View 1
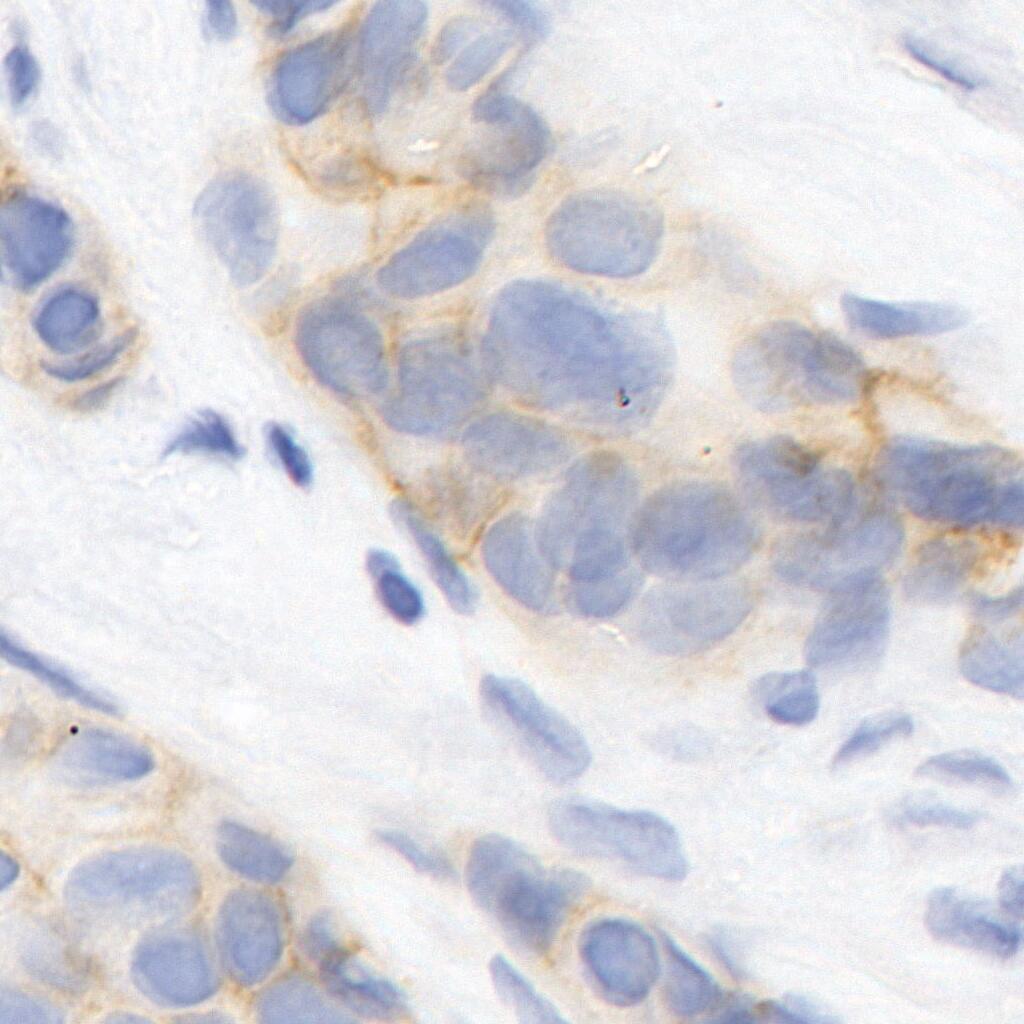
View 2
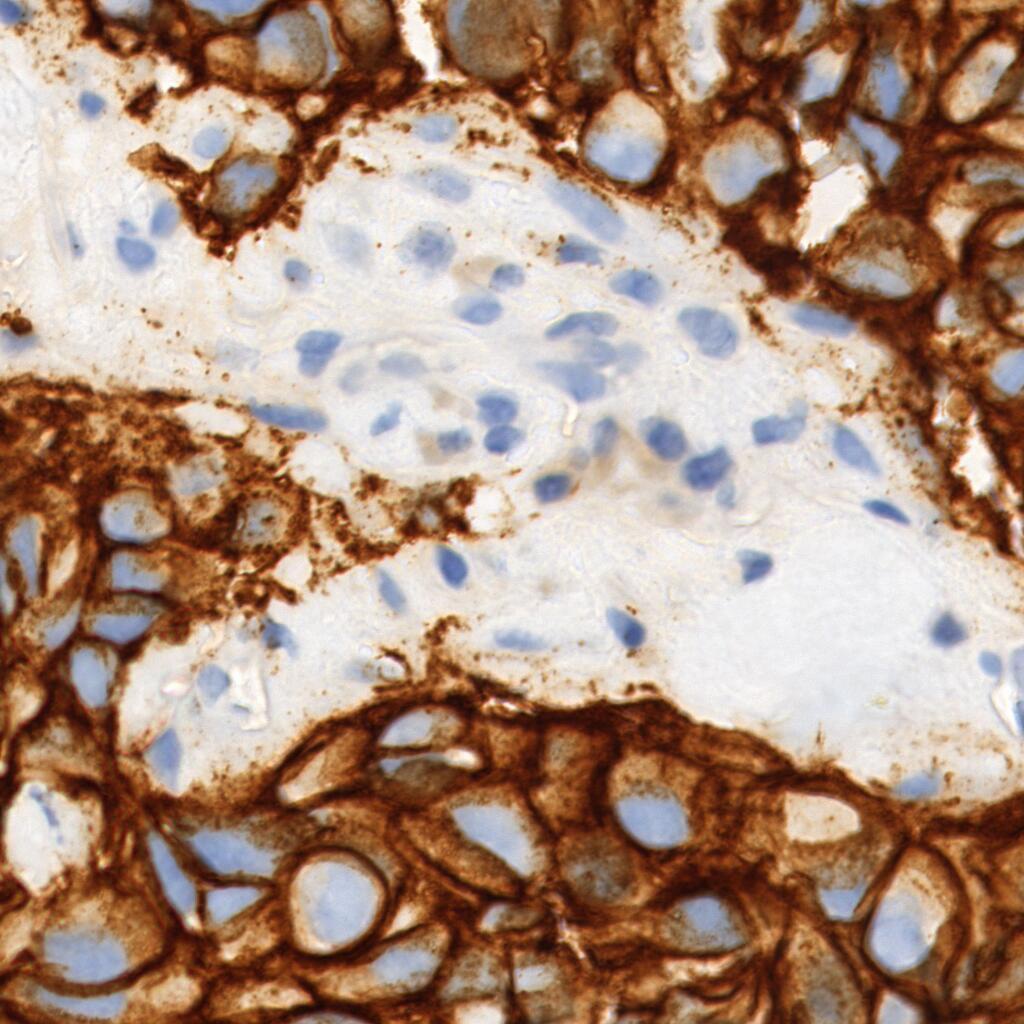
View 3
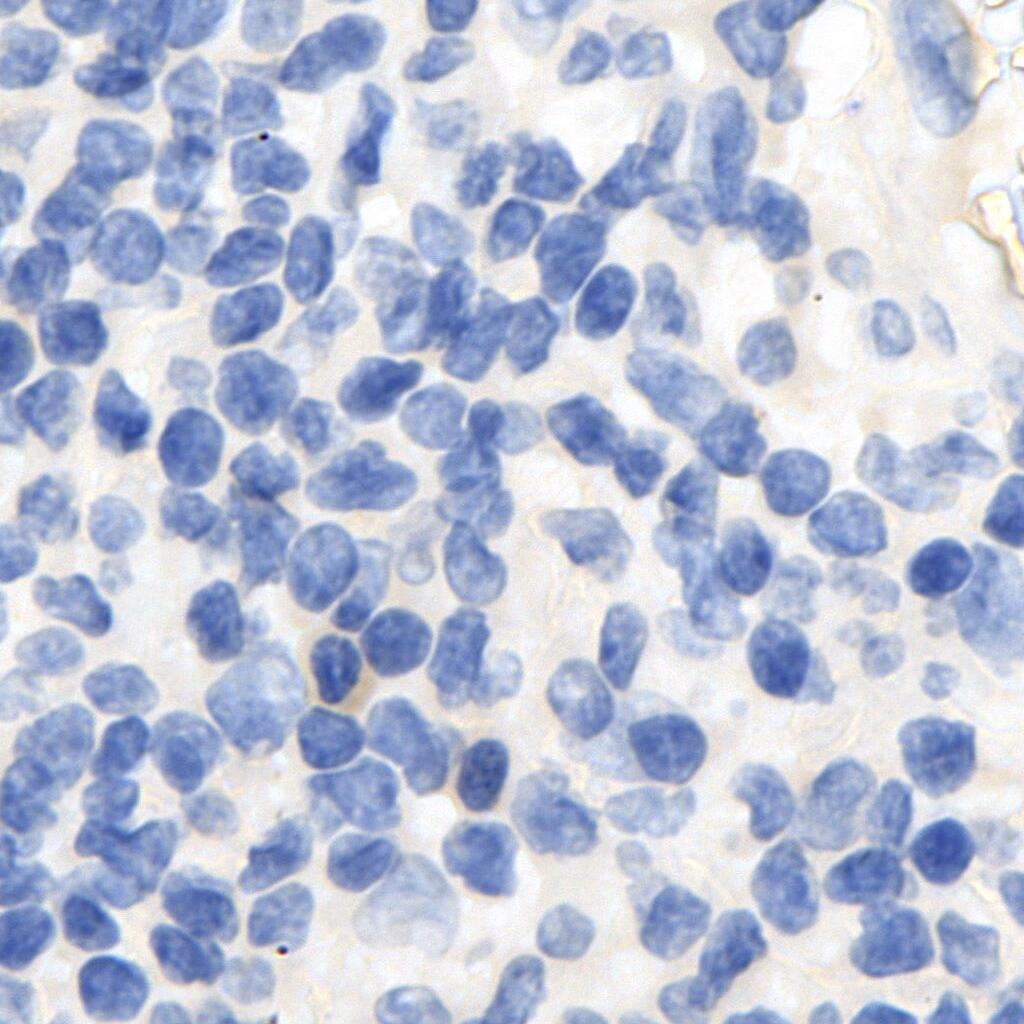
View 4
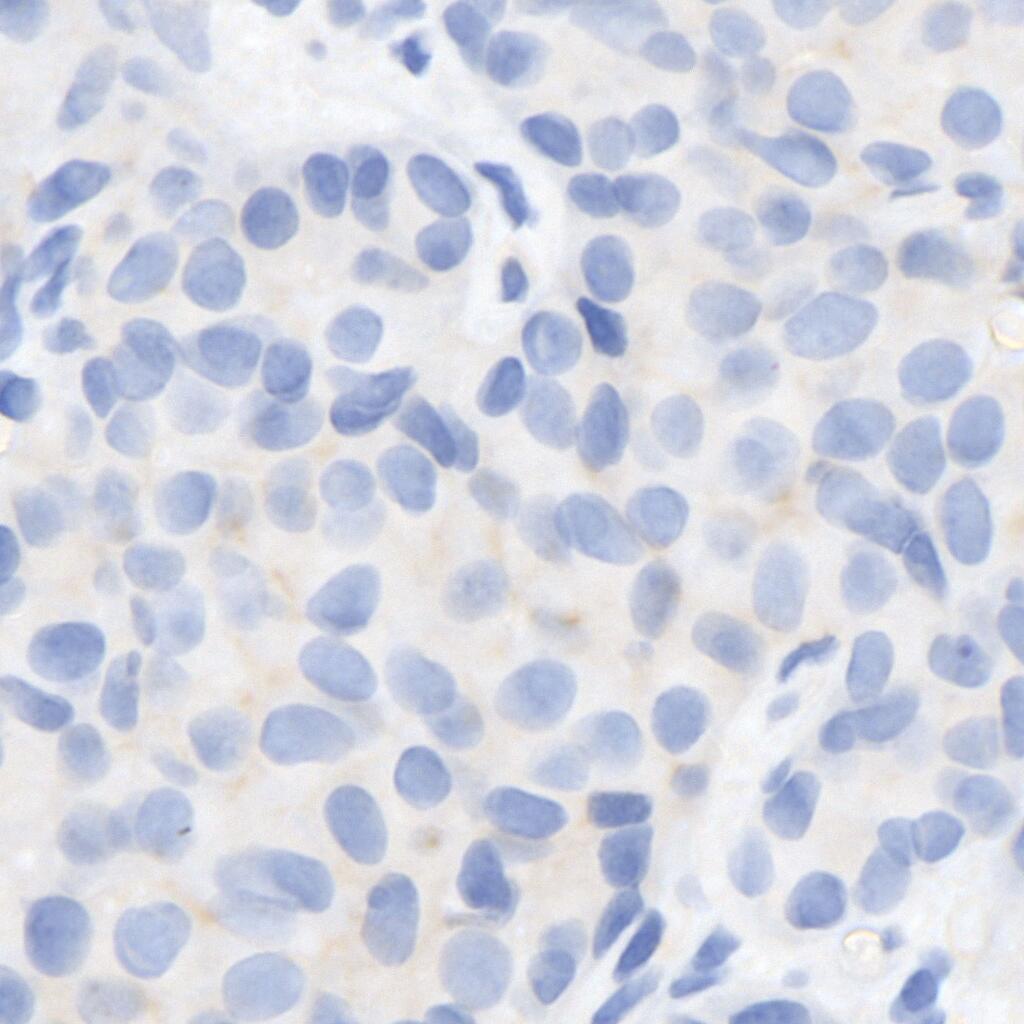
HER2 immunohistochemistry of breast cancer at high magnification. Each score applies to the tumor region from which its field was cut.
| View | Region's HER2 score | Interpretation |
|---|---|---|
| 1 | 1+ | negative |
| 2 | 3+ | positive |
| 3 | 0 | negative |
| 4 | 0 | negative |